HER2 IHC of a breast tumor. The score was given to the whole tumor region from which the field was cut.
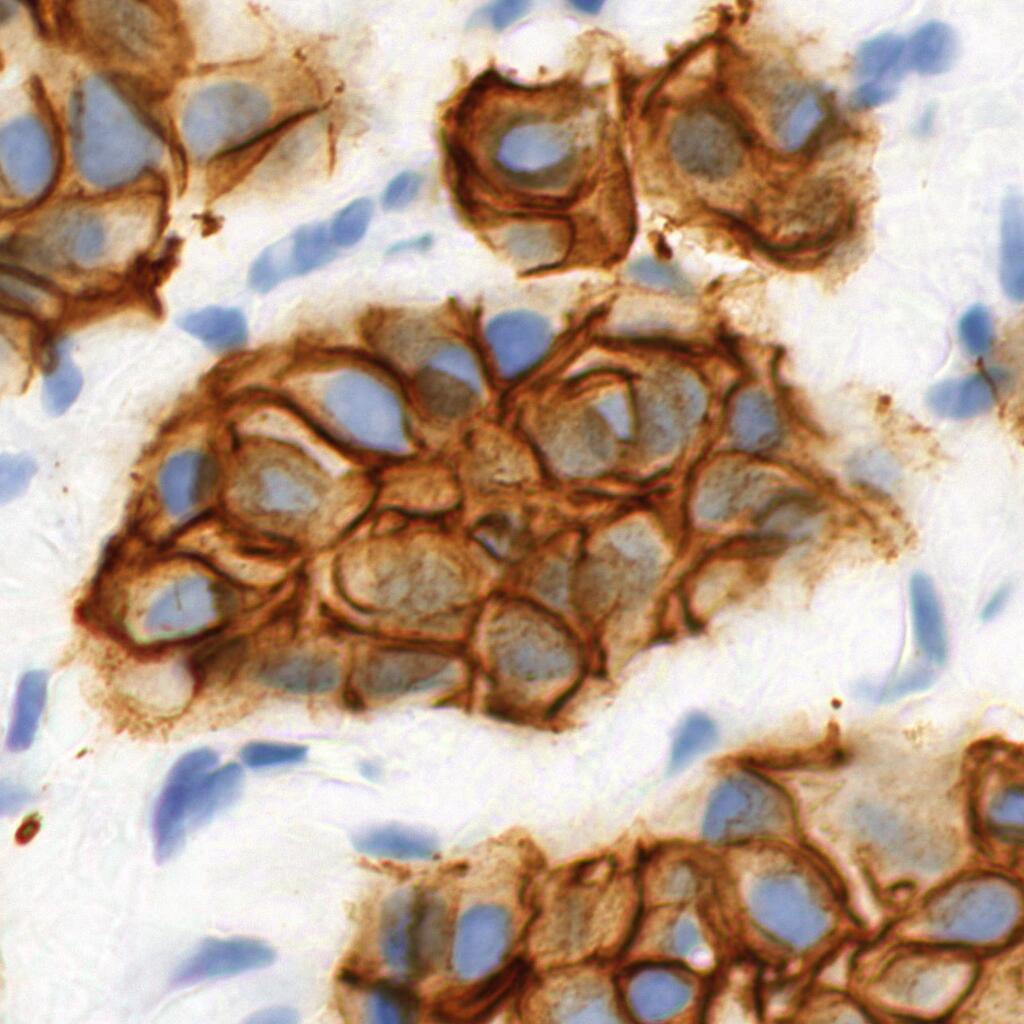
The region scores 3+, which is positive.